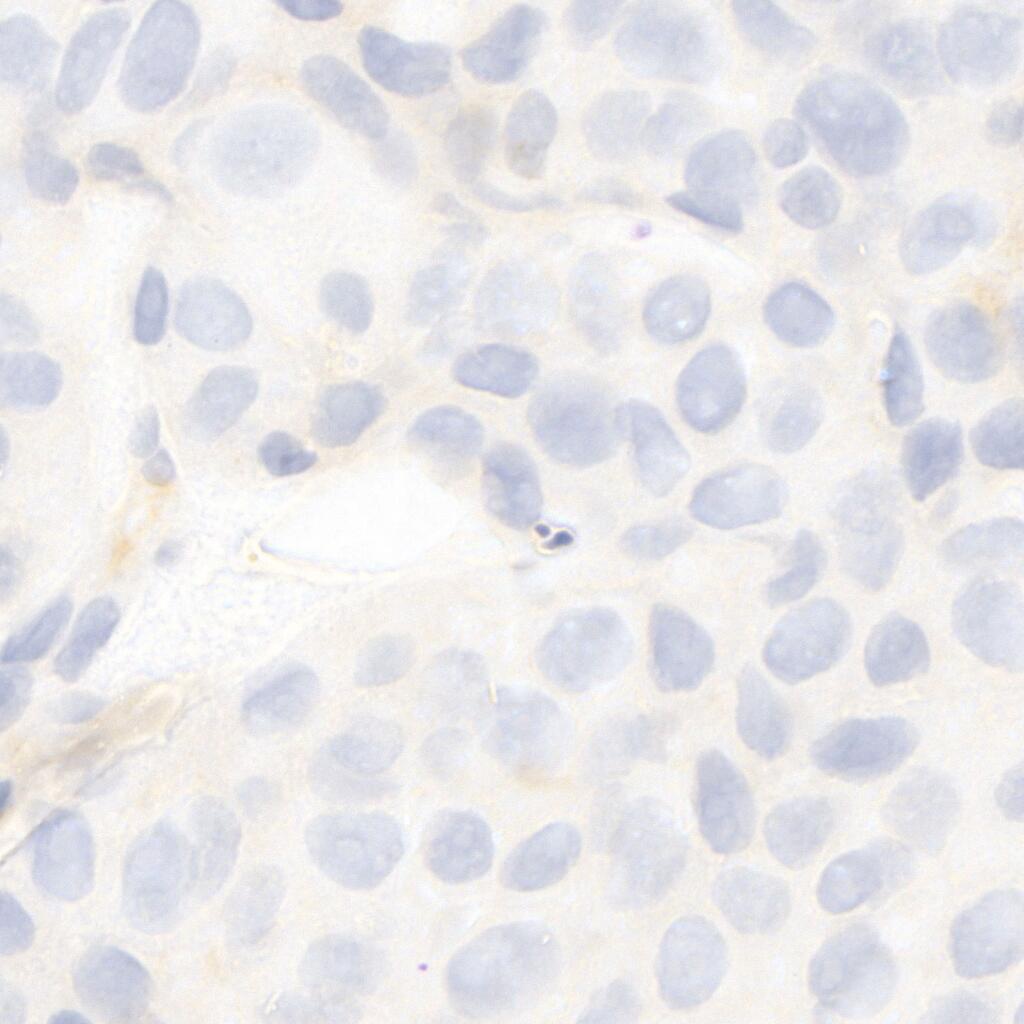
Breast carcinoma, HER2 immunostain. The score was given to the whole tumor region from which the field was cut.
HER2 score of the region: 0
Interpretation: negative